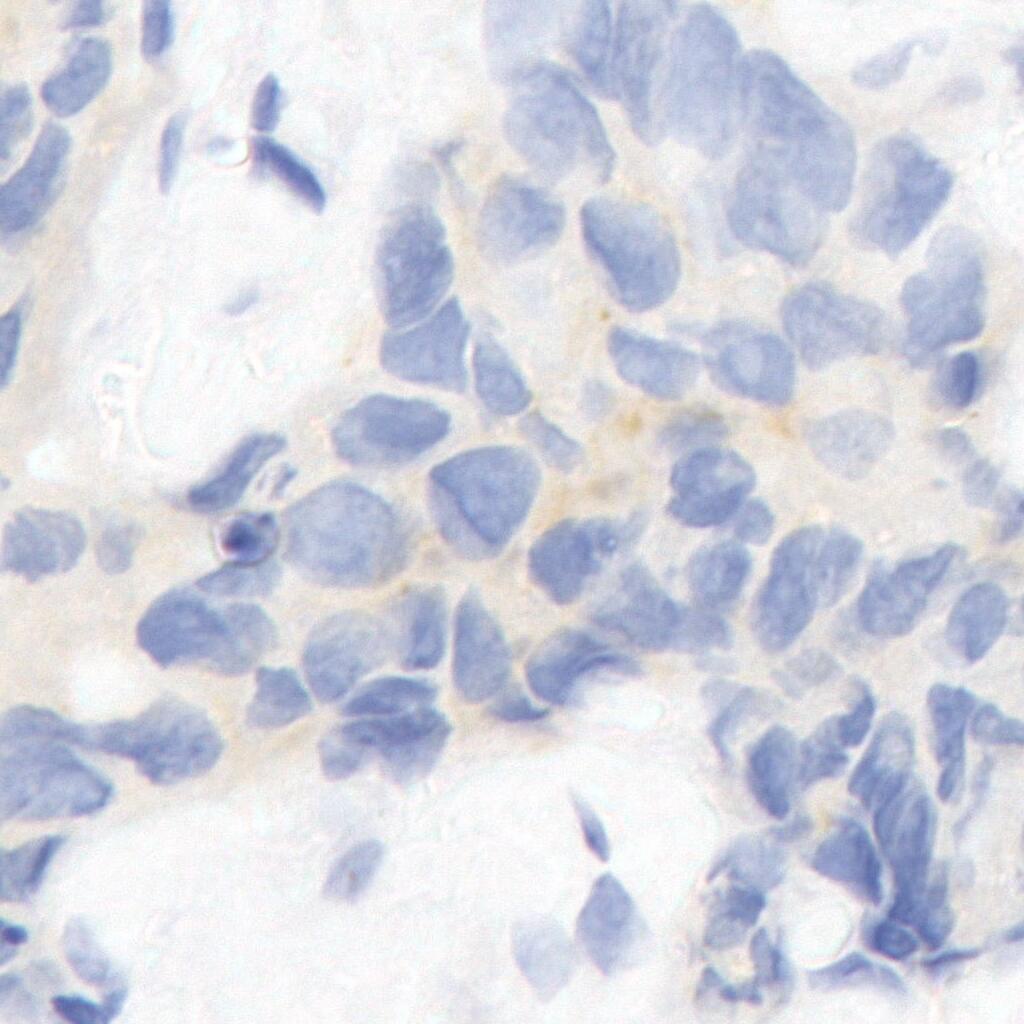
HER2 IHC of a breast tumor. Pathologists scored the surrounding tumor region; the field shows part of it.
{"region_her2_score": "0", "interpretation": "negative"}